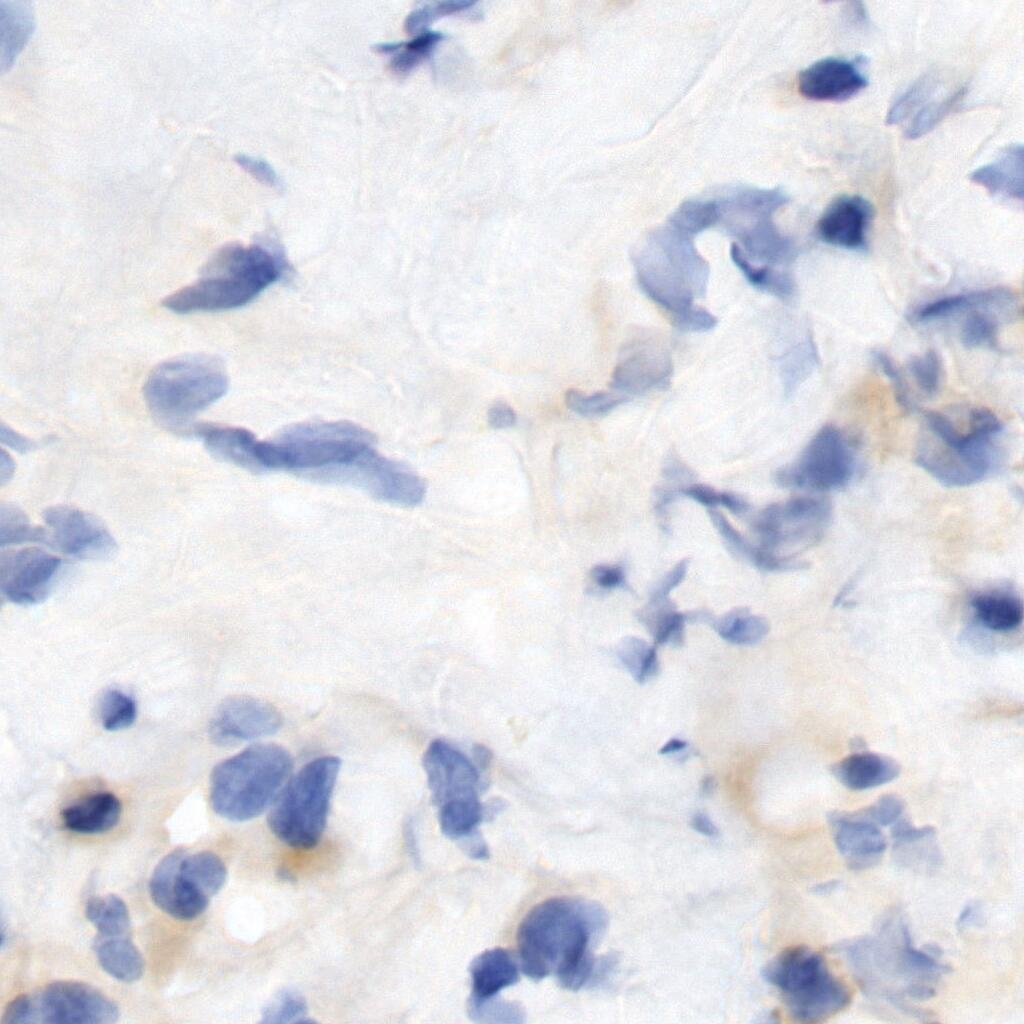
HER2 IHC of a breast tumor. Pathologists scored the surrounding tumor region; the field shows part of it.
HER2 score of the region: 0 (negative).